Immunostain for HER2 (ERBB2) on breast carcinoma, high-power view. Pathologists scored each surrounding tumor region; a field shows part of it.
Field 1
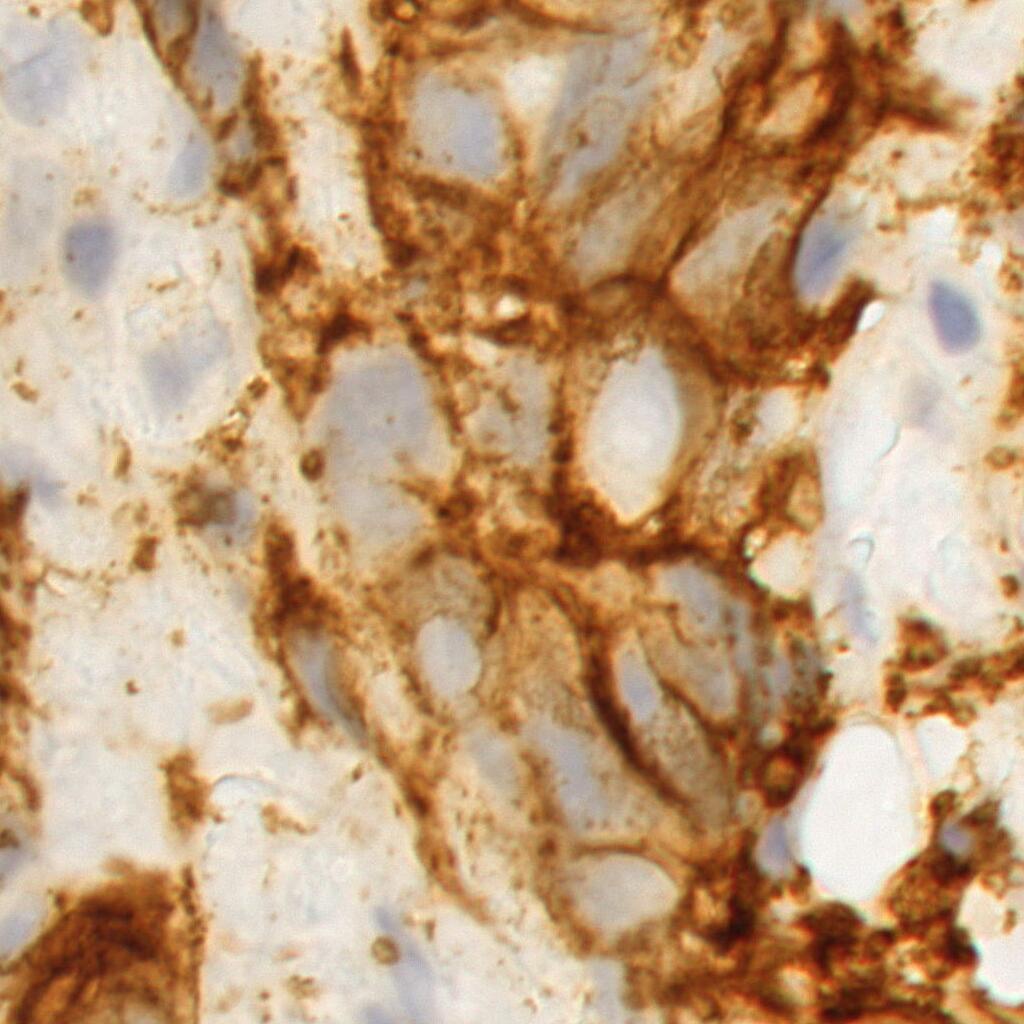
The region scores 3+, a score defined as strong, complete circumferential membrane staining in more than 10% of tumor cells. The result is positive. One field does not decide a patient's score, which is read over all tumor cells in the specimen.
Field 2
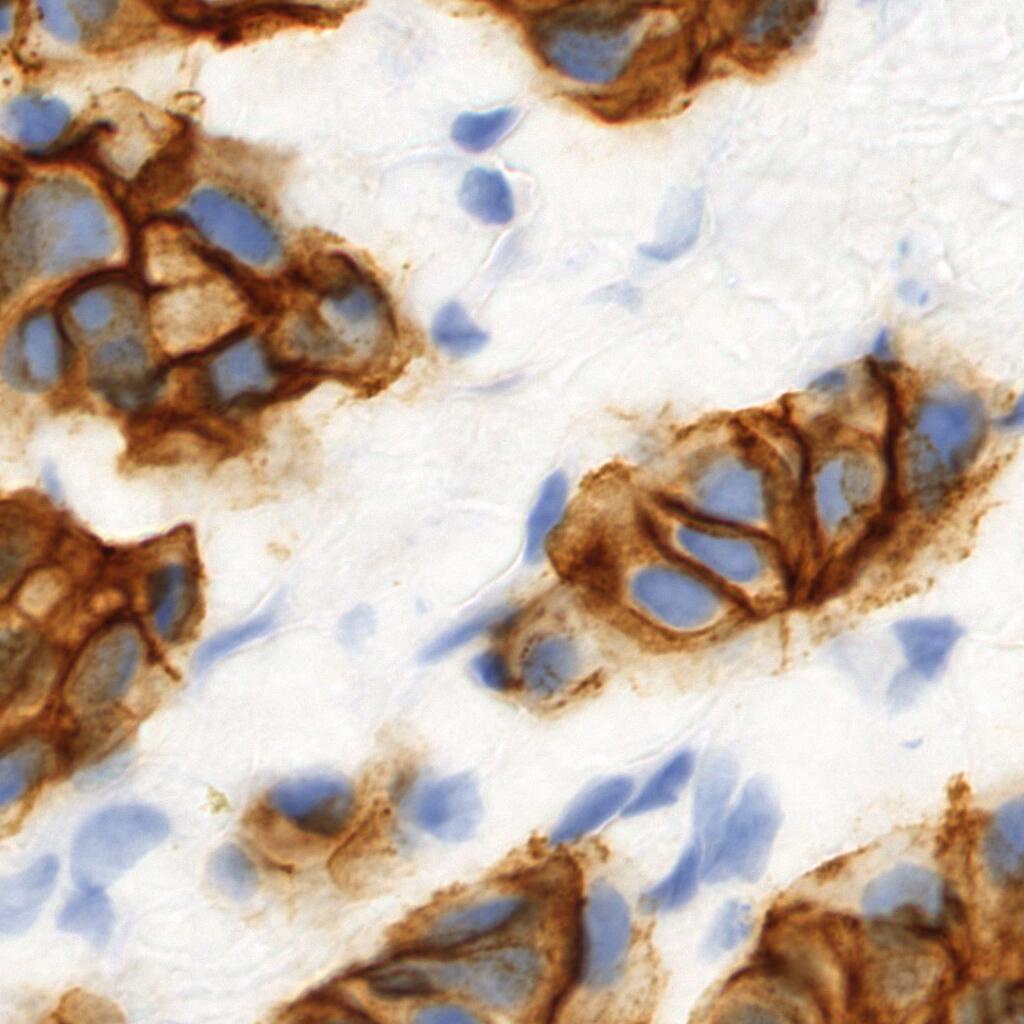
IHC score of the tumor region: 3+, positive.
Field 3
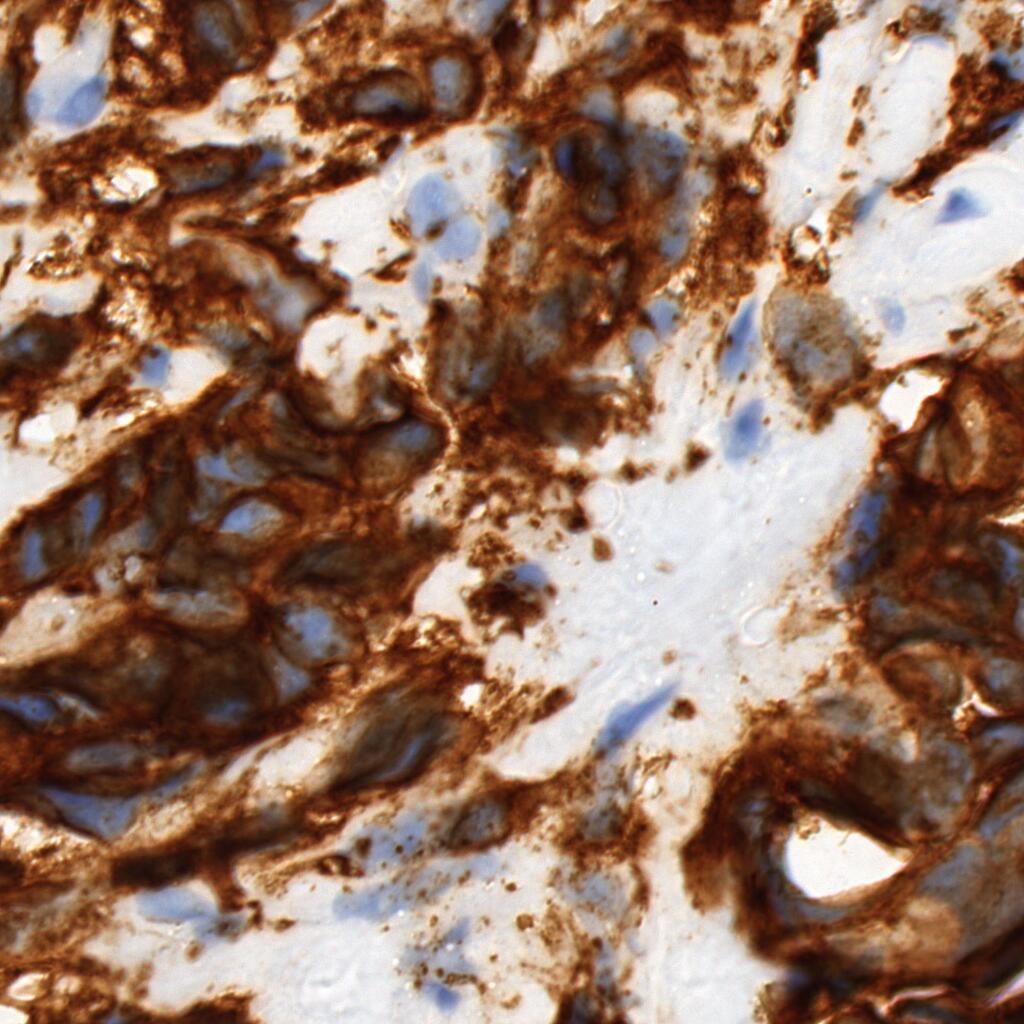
Region's HER2 IHC score: 3+, positive. This score means strong, complete circumferential membrane staining in more than 10% of tumor cells.
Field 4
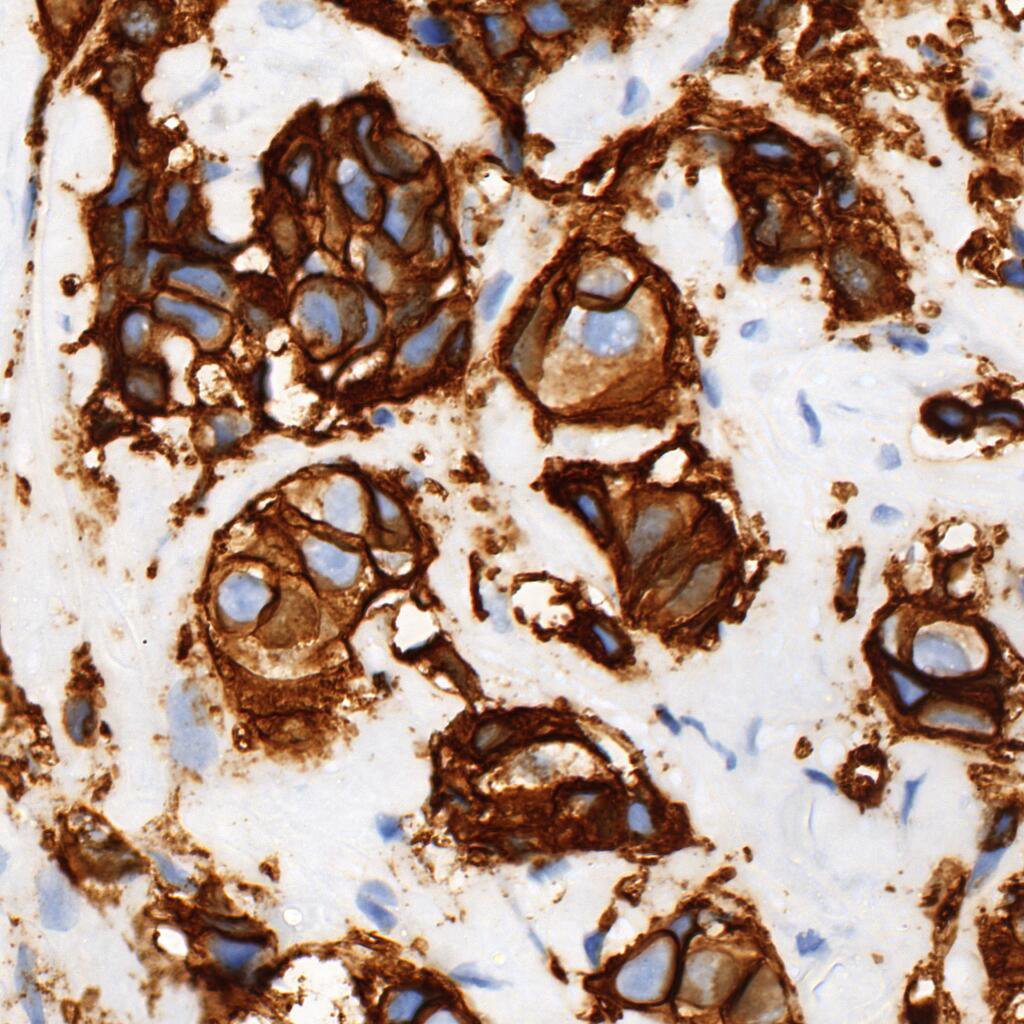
Region's HER2 IHC score: 3+, positive. This score means intense, complete circumferential membrane staining in over 10% of tumor cells.